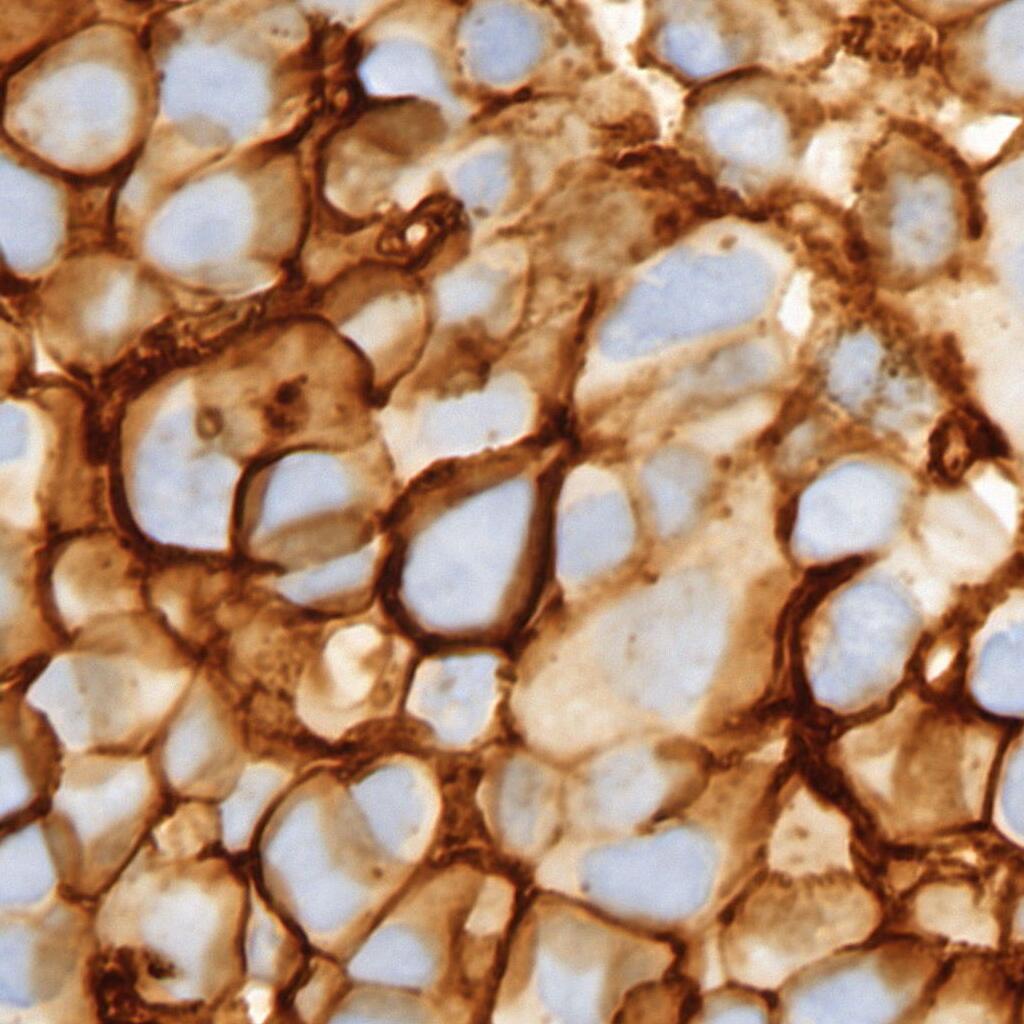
HER2 IHC of a breast tumor.
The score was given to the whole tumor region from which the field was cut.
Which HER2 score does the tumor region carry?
HER2 score of the region: 3+, positive. This score means strong, complete circumferential membrane staining in more than 10% of tumor cells.